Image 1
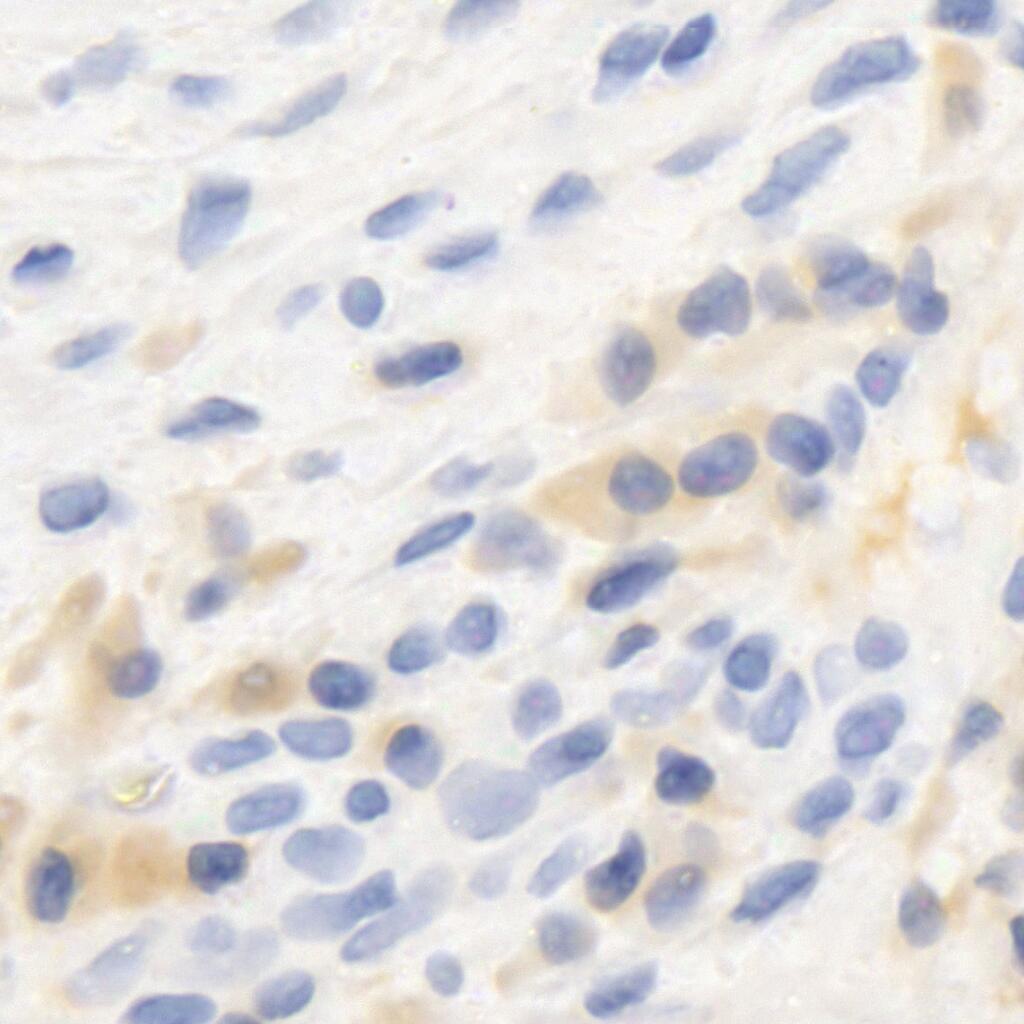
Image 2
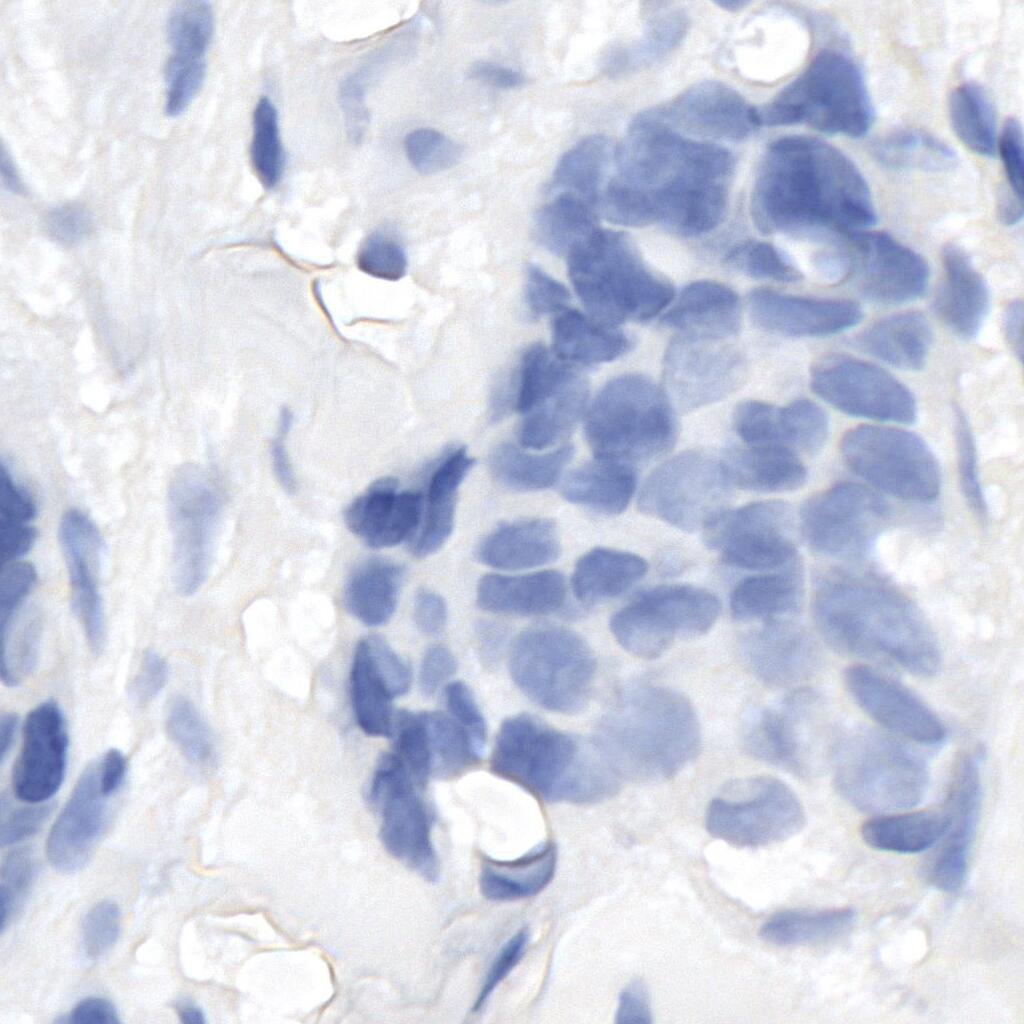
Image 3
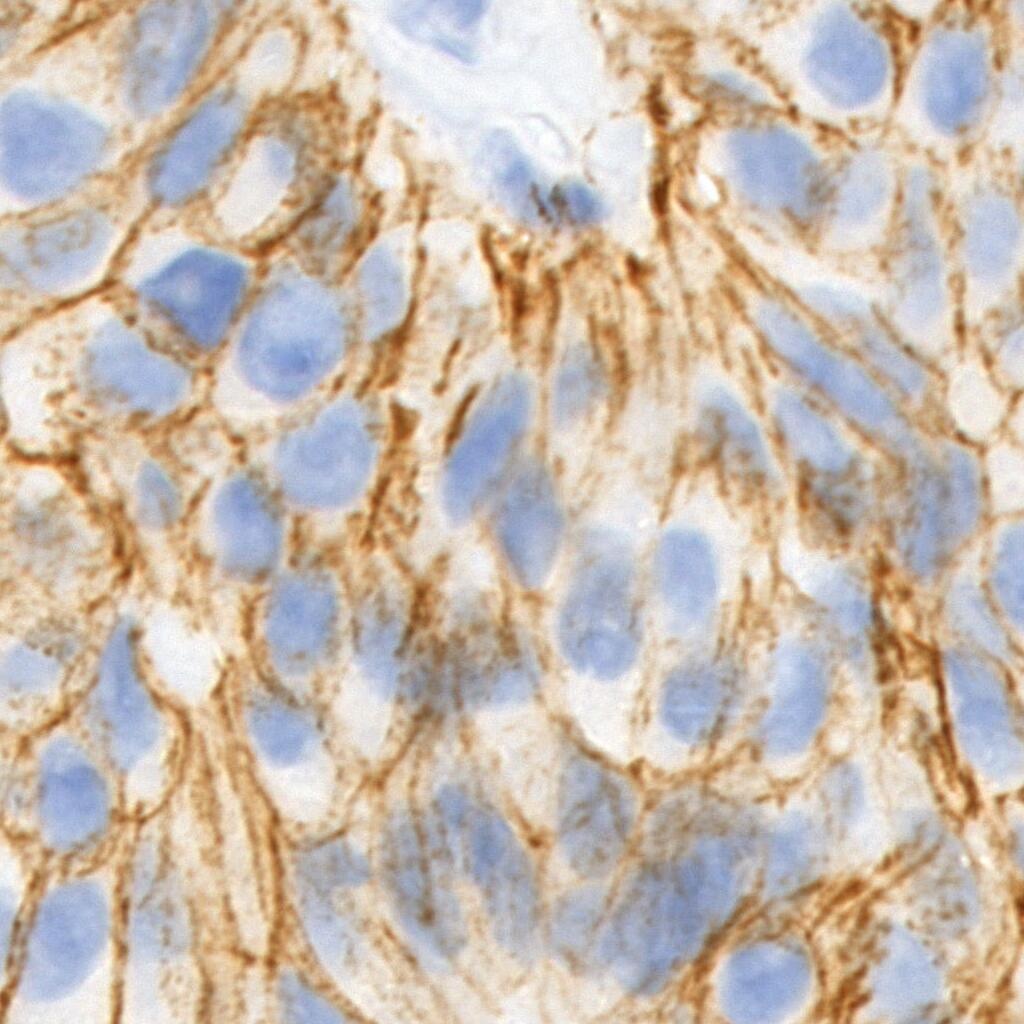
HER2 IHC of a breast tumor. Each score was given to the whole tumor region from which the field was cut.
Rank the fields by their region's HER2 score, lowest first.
Image 2 (0), Image 1 (1+), Image 3 (2+).
Image 1: negative.
Image 2: negative.
Image 3: equivocal.